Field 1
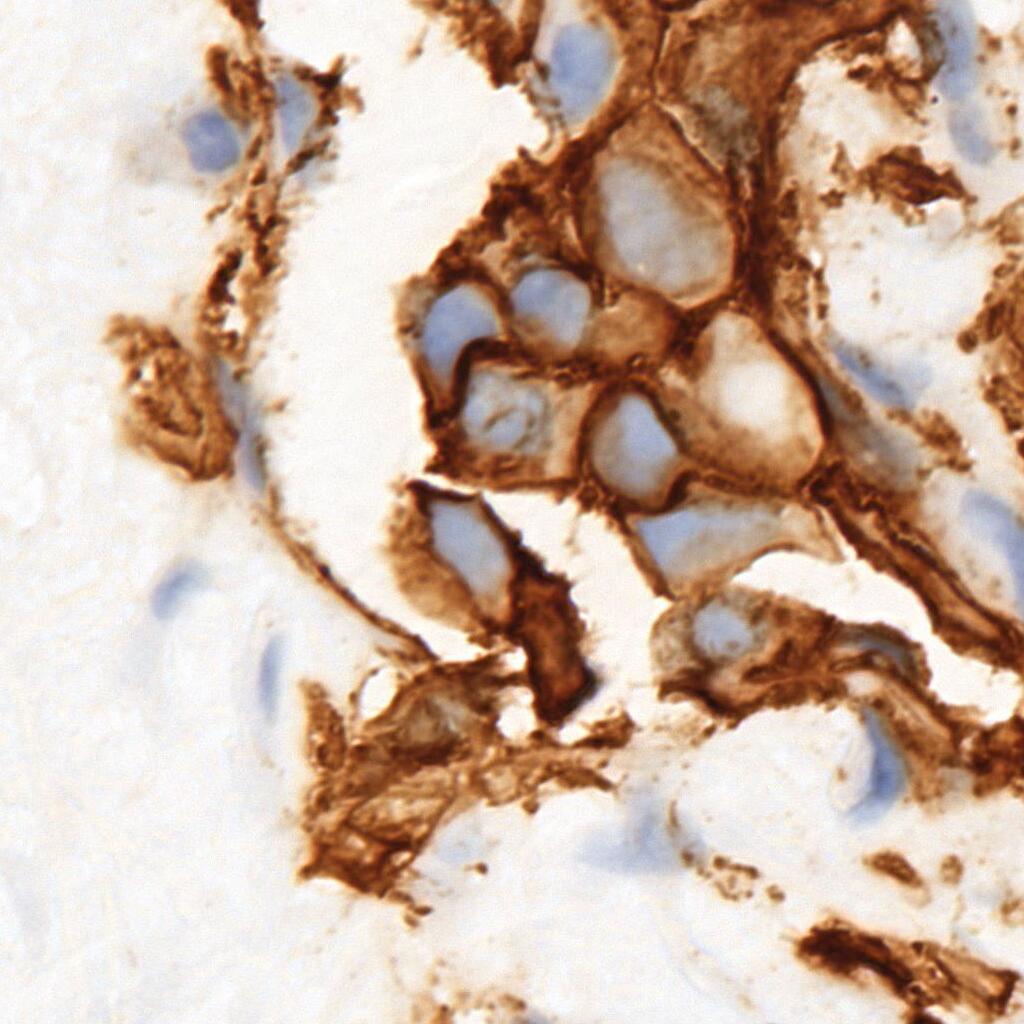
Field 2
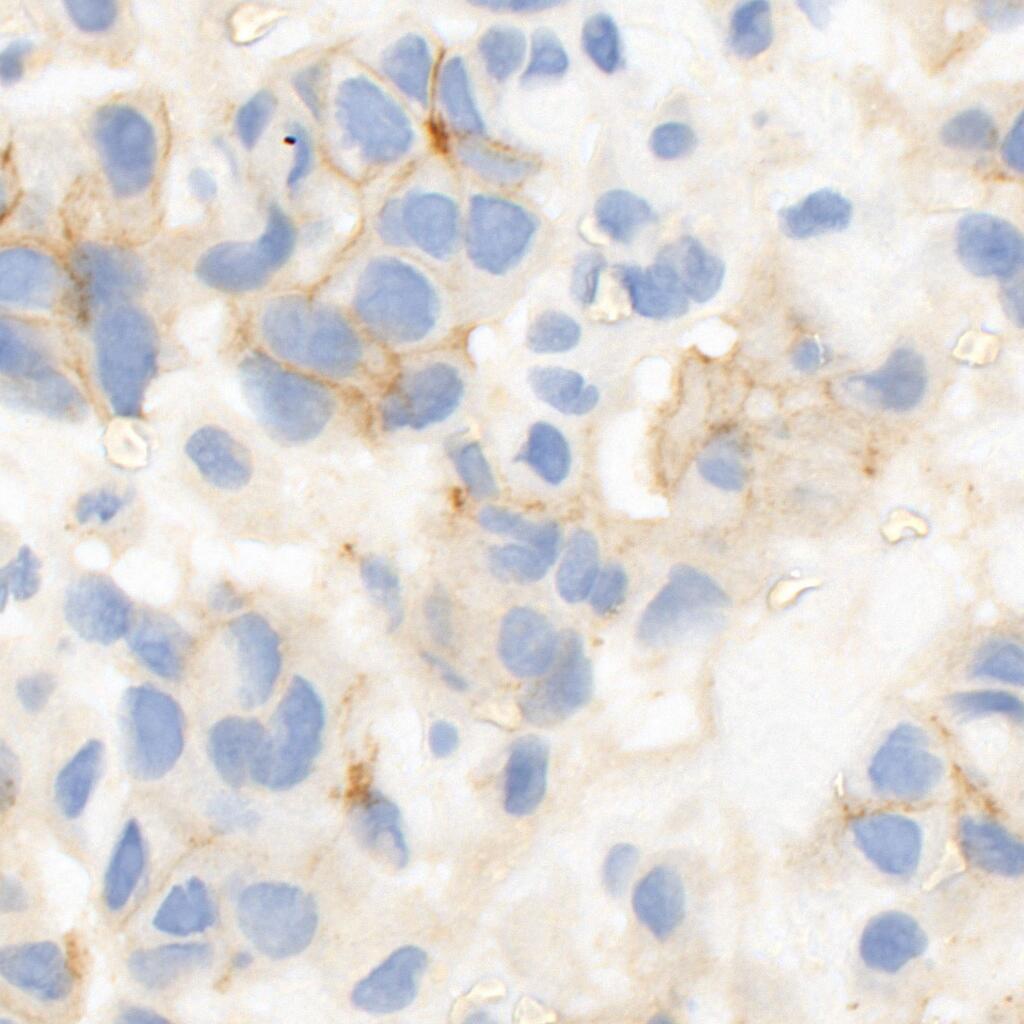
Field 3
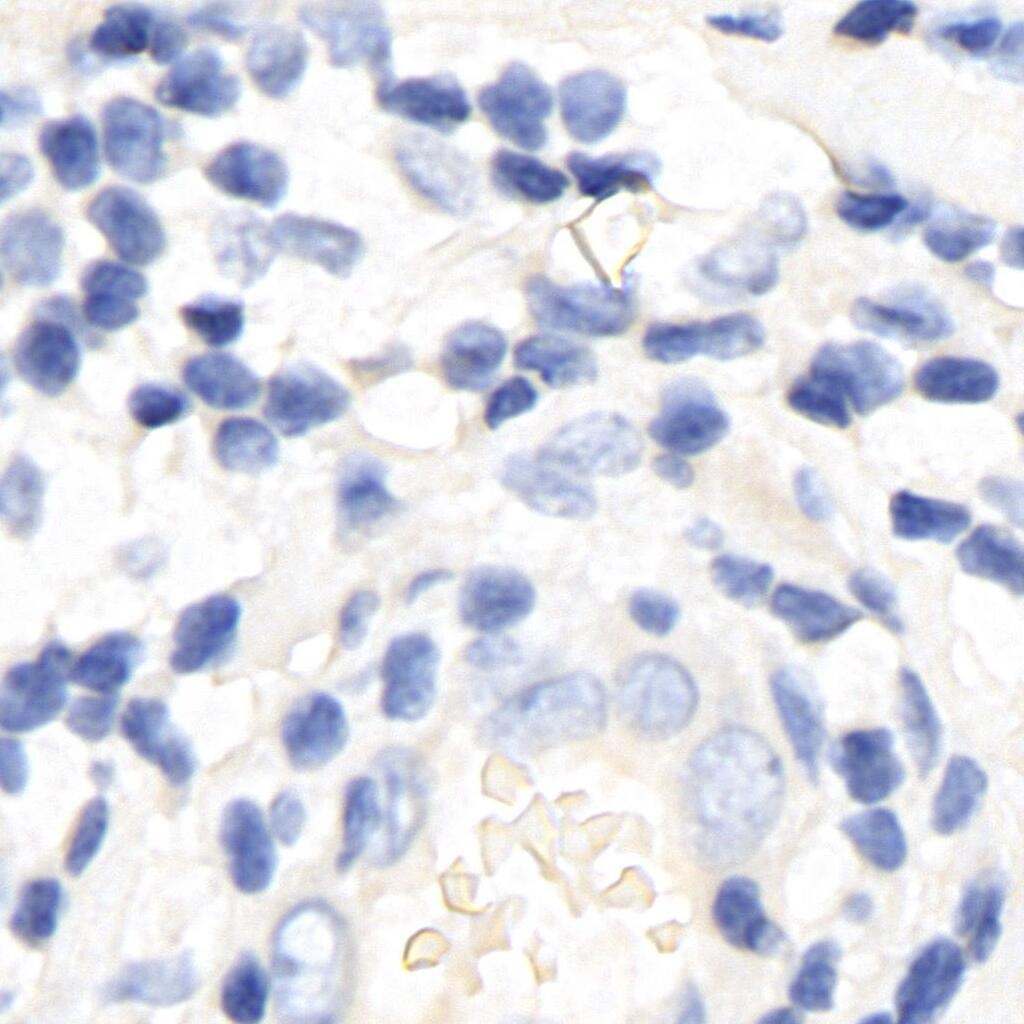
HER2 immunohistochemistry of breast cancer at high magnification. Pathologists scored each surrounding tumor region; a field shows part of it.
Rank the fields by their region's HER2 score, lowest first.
Field 3 (0), Field 2 (1+), Field 1 (3+).
Field 1: positive.
Field 2: negative.
Field 3: negative.